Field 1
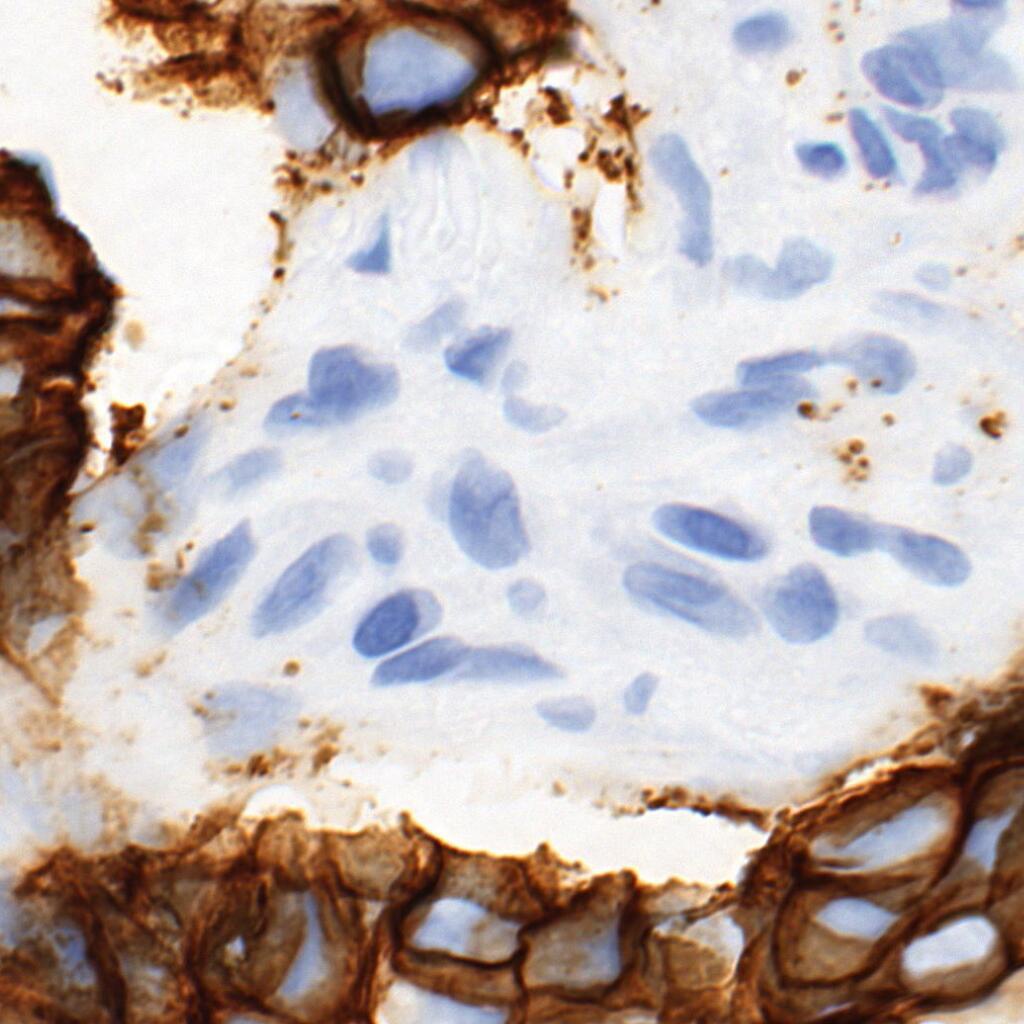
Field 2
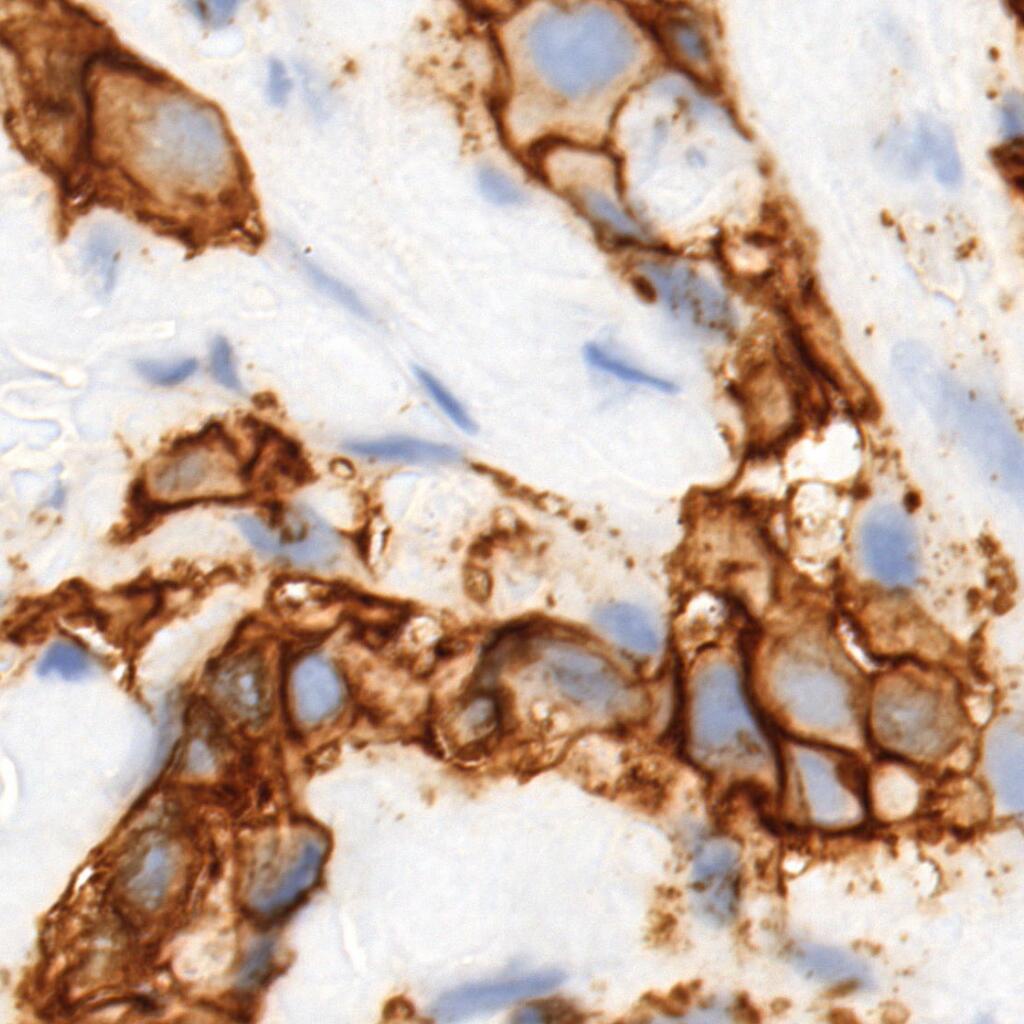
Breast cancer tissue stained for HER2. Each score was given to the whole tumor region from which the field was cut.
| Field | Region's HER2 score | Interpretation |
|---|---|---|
| 1 | 3+ | positive |
| 2 | 3+ | positive |